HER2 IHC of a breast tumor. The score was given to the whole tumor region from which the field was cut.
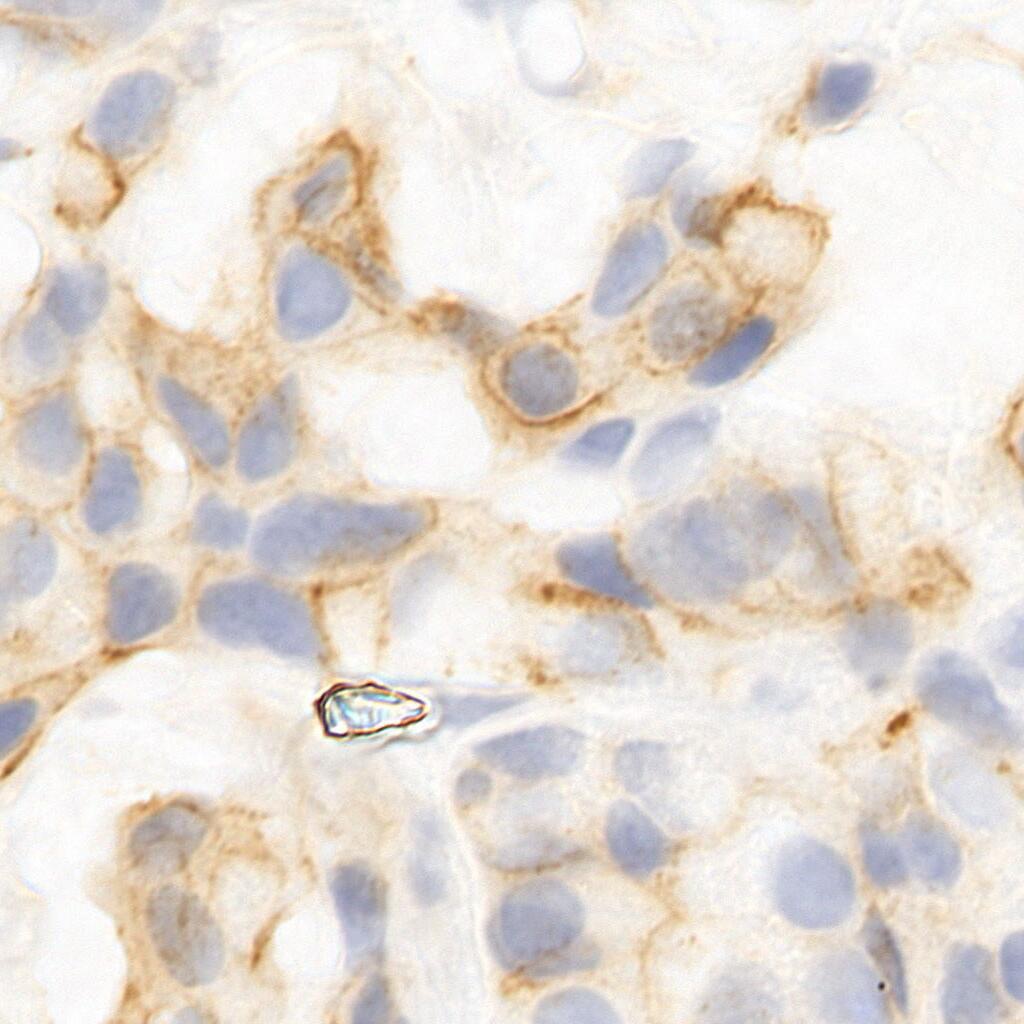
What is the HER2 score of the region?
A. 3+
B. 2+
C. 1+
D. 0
C. 1+